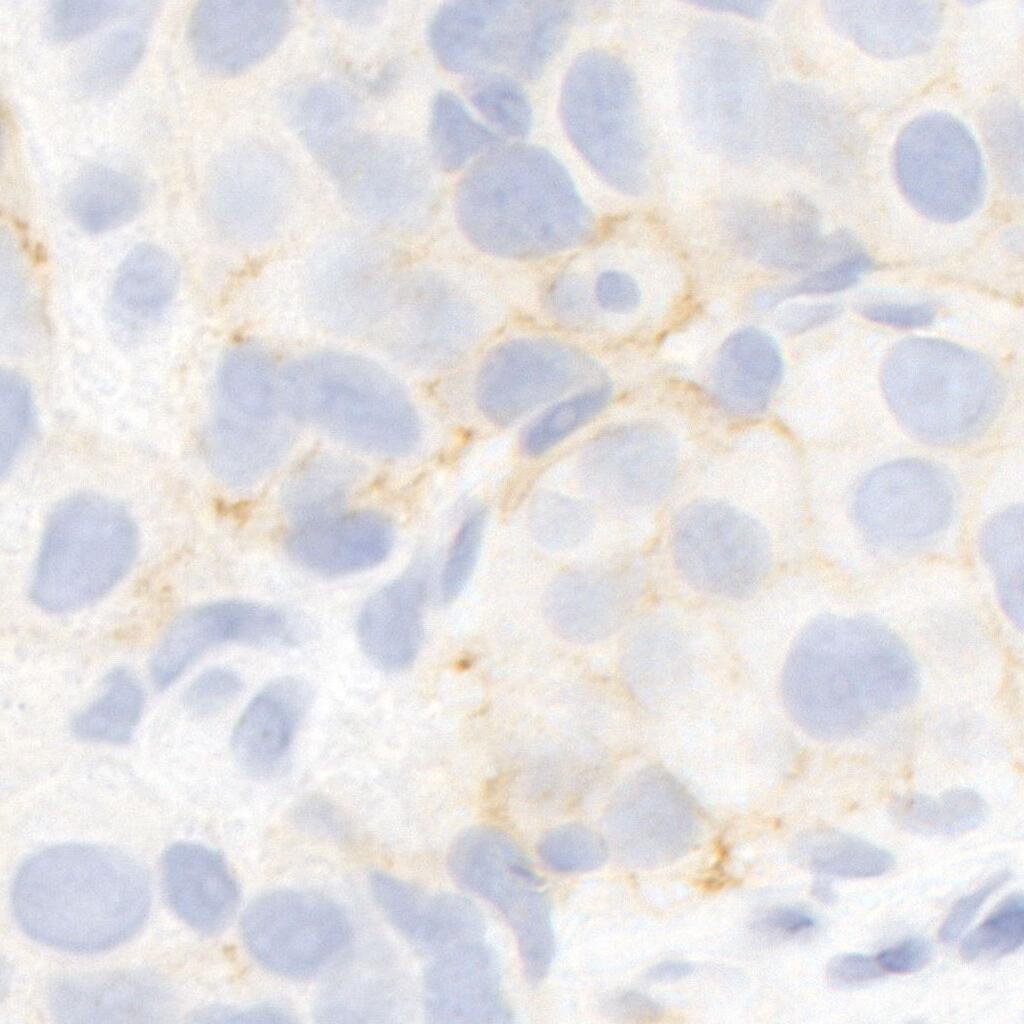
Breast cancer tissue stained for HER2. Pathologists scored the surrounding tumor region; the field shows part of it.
HER2 score of the region: 1+ (negative).